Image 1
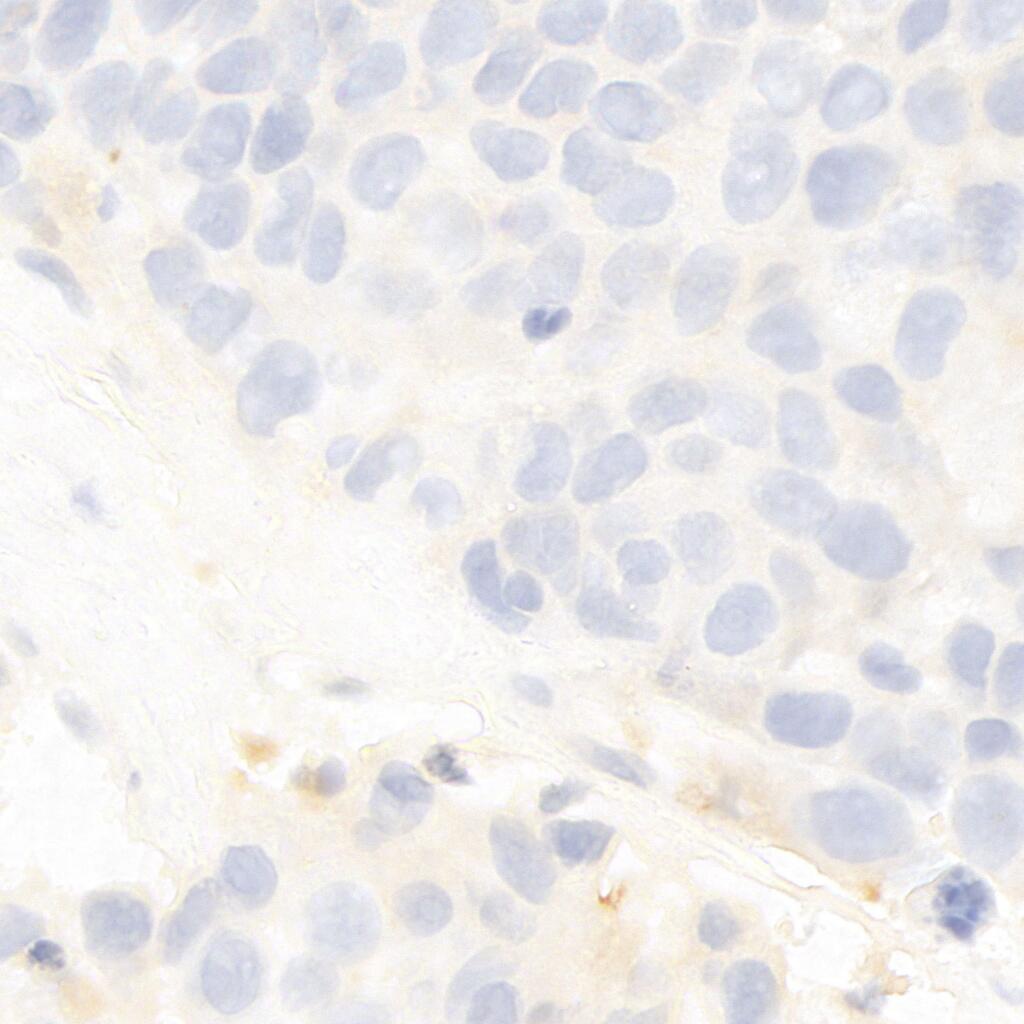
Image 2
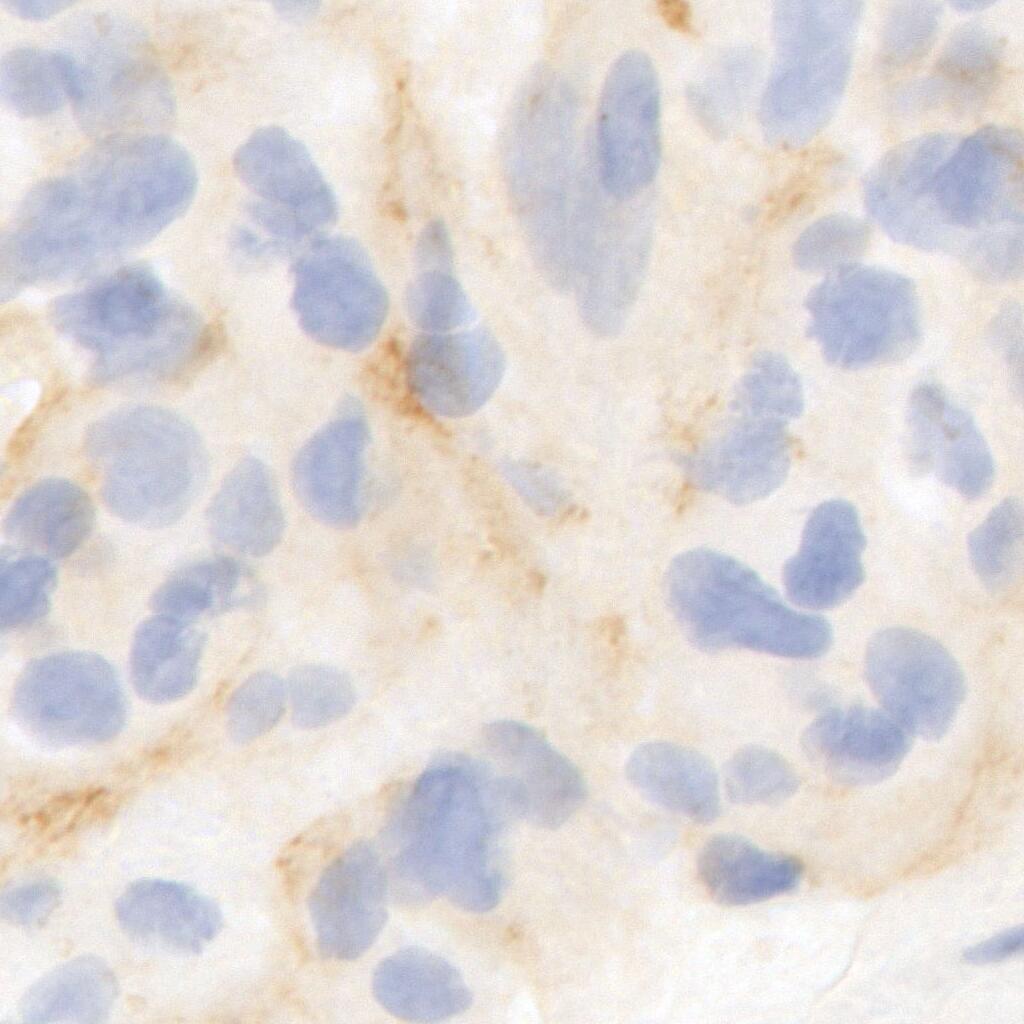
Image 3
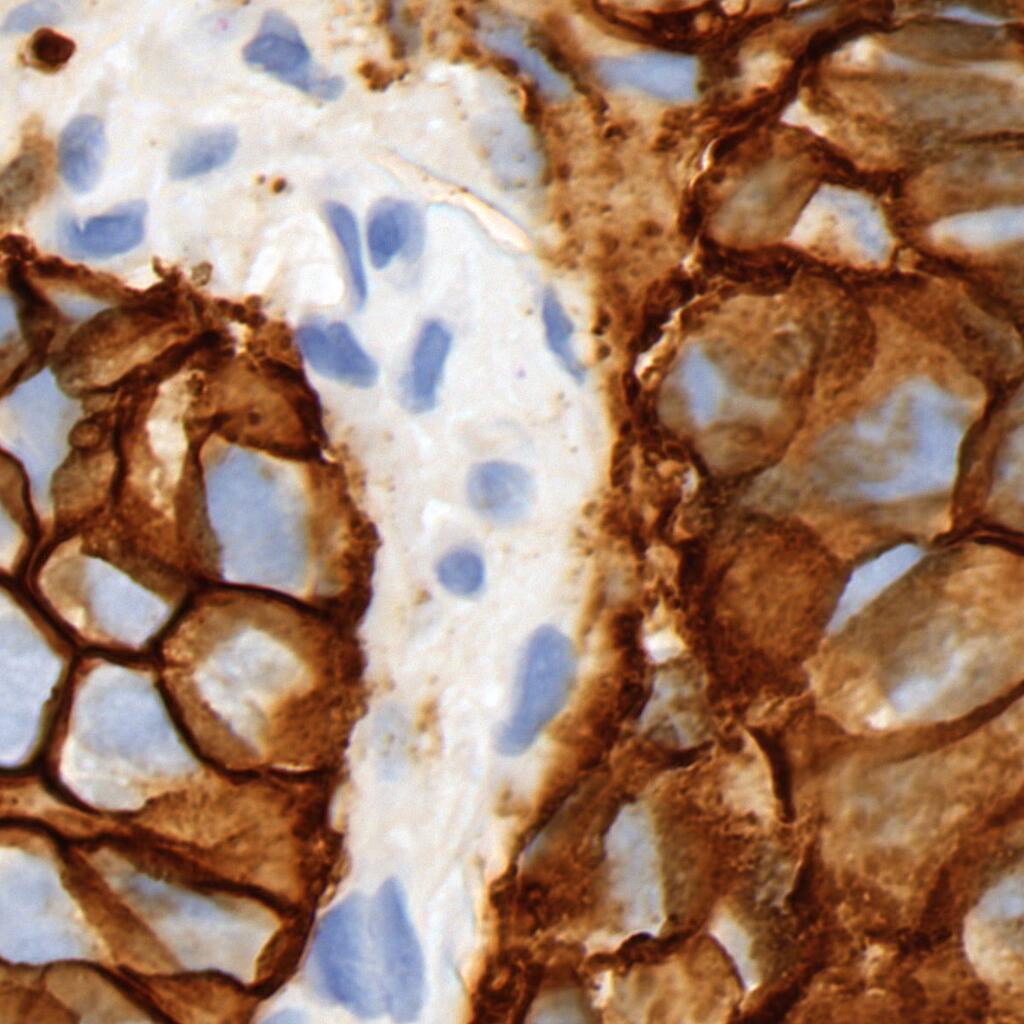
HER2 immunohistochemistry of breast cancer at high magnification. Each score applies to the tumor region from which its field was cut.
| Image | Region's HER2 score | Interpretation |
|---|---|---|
| 1 | 0 | negative |
| 2 | 1+ | negative |
| 3 | 3+ | positive |